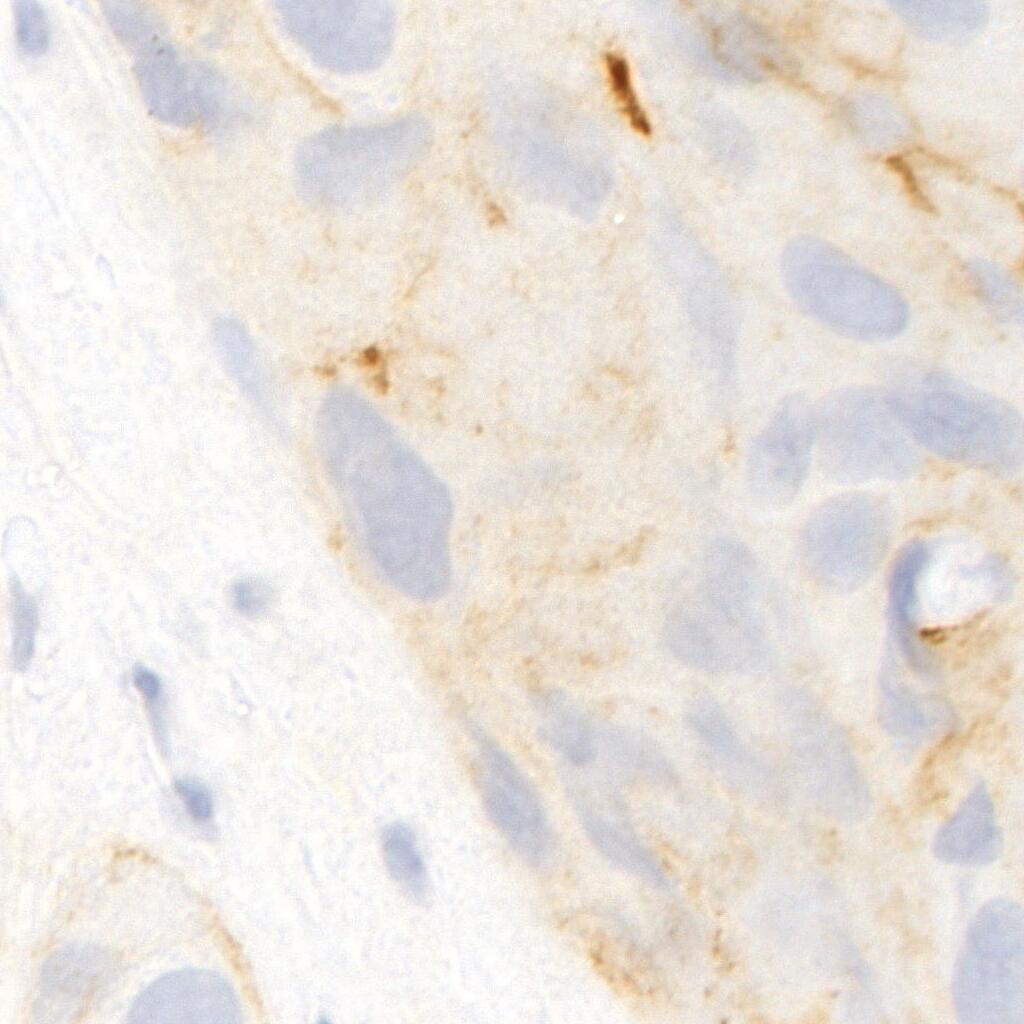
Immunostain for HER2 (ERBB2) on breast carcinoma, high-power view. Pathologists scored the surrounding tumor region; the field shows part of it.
Region's HER2 IHC score: 1+
Interpretation: negative